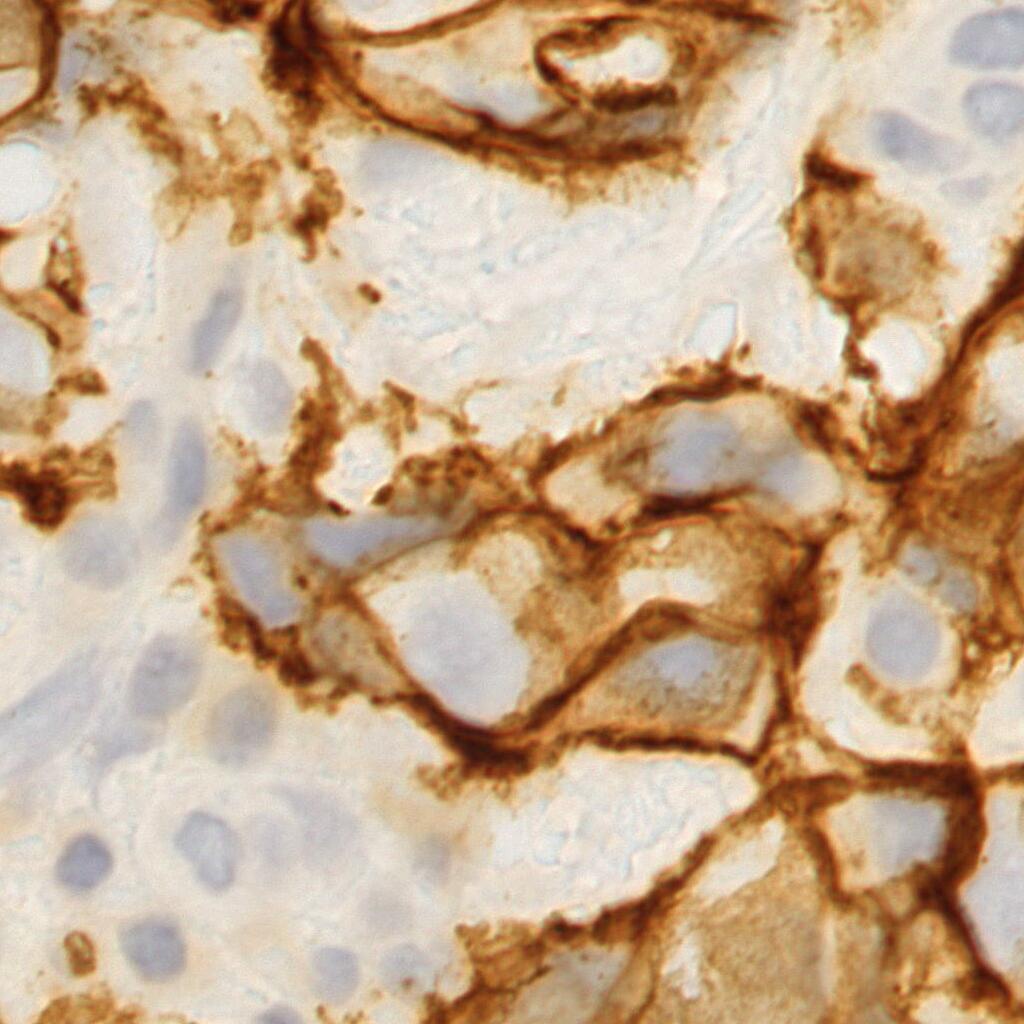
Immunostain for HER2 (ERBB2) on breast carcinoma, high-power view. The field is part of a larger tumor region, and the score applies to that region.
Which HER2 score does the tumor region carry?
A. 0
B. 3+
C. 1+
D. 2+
B. 3+